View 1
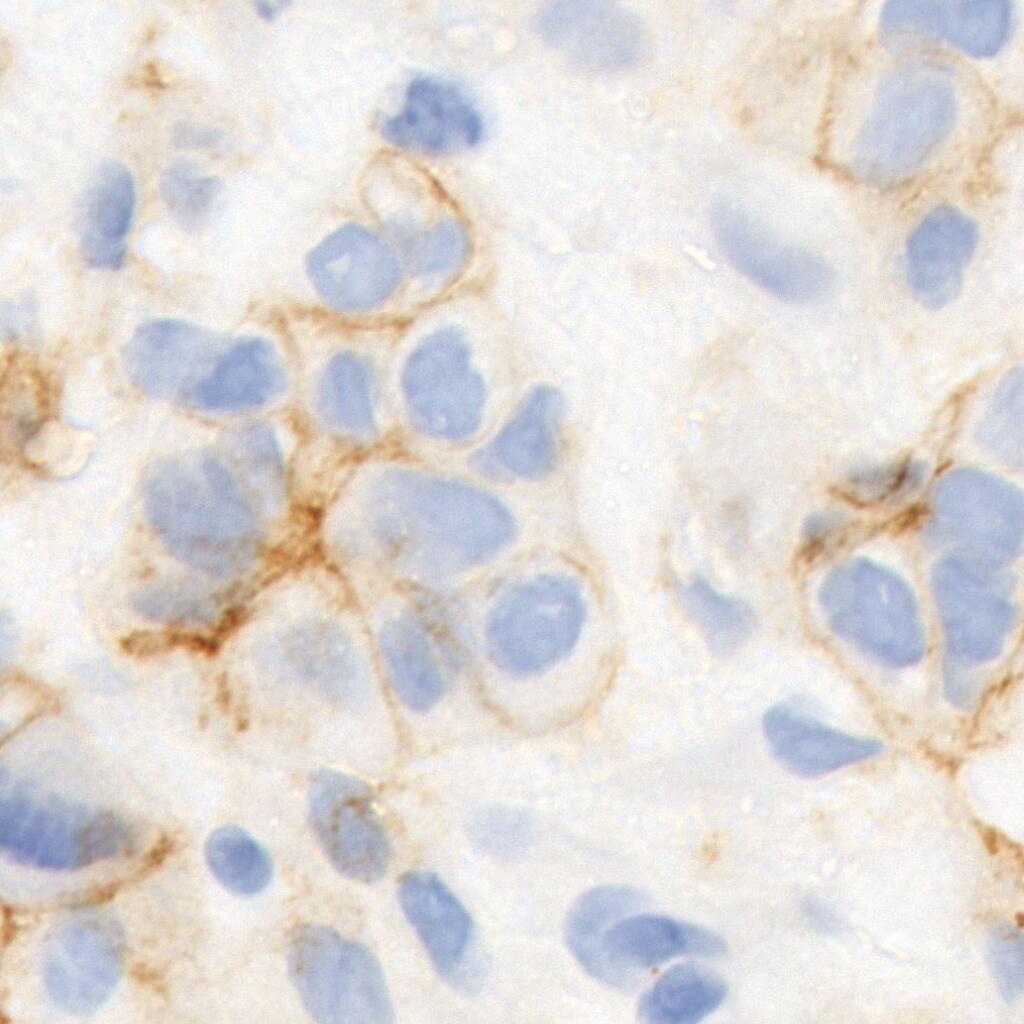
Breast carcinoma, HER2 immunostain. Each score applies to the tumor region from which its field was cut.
HER2 score of the region: 1+
Interpretation: negative
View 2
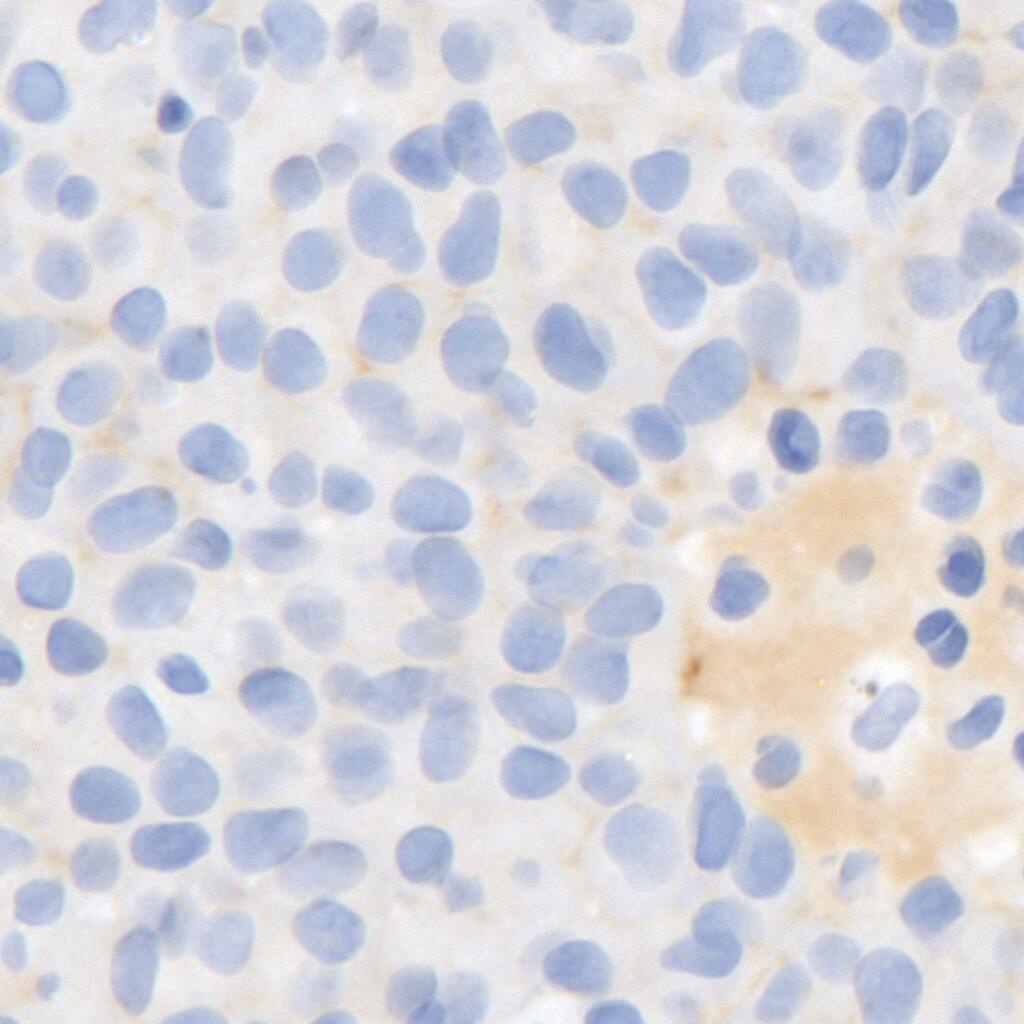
HER2 score of the region: 0
Interpretation: negative
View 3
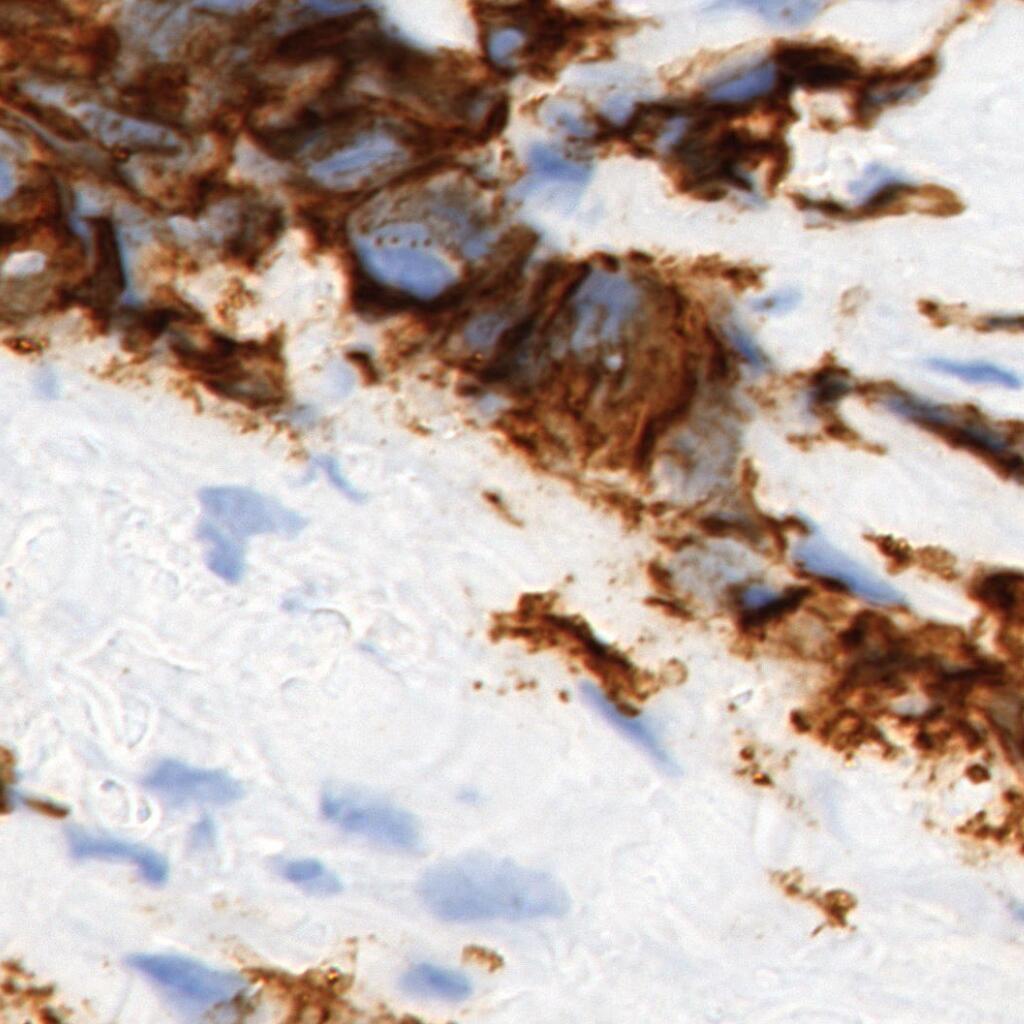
HER2 score of the region: 3+
Interpretation: positive
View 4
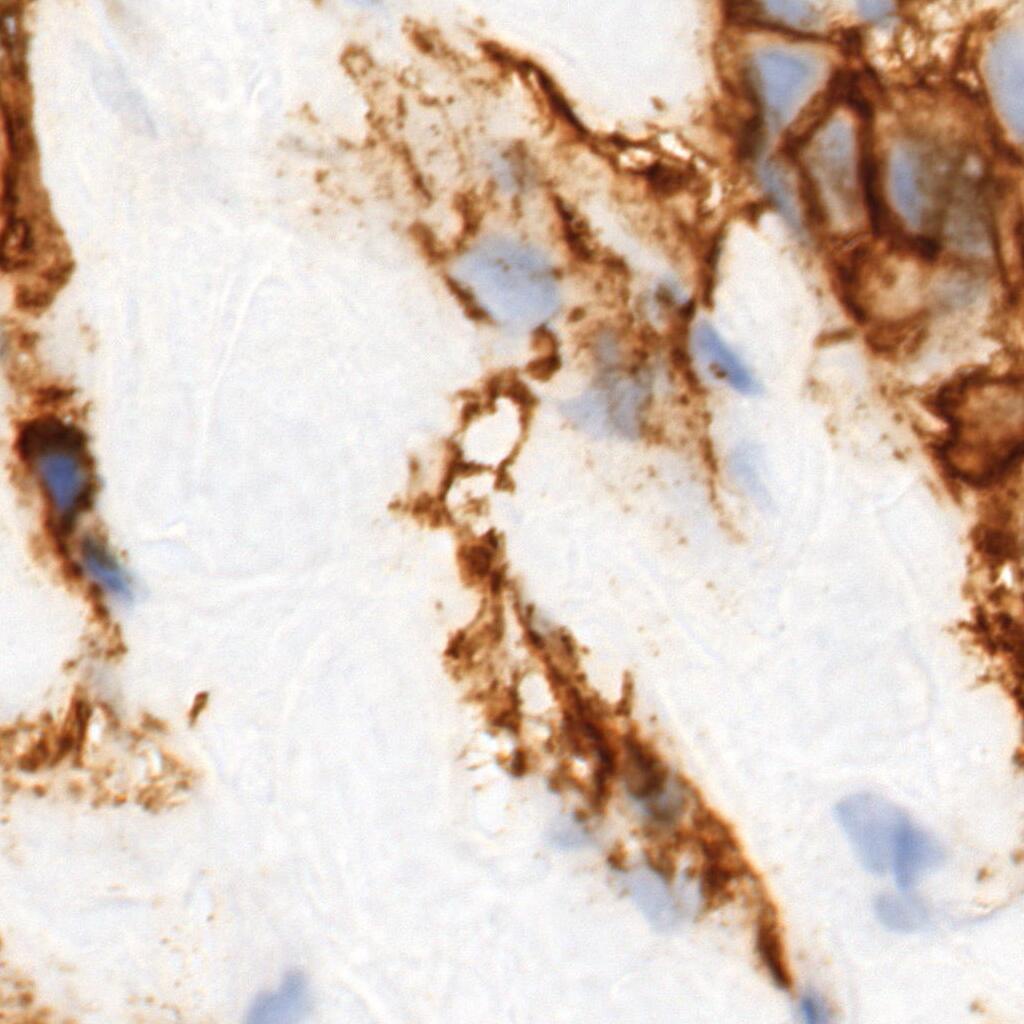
HER2 score of the region: 3+
Interpretation: positive